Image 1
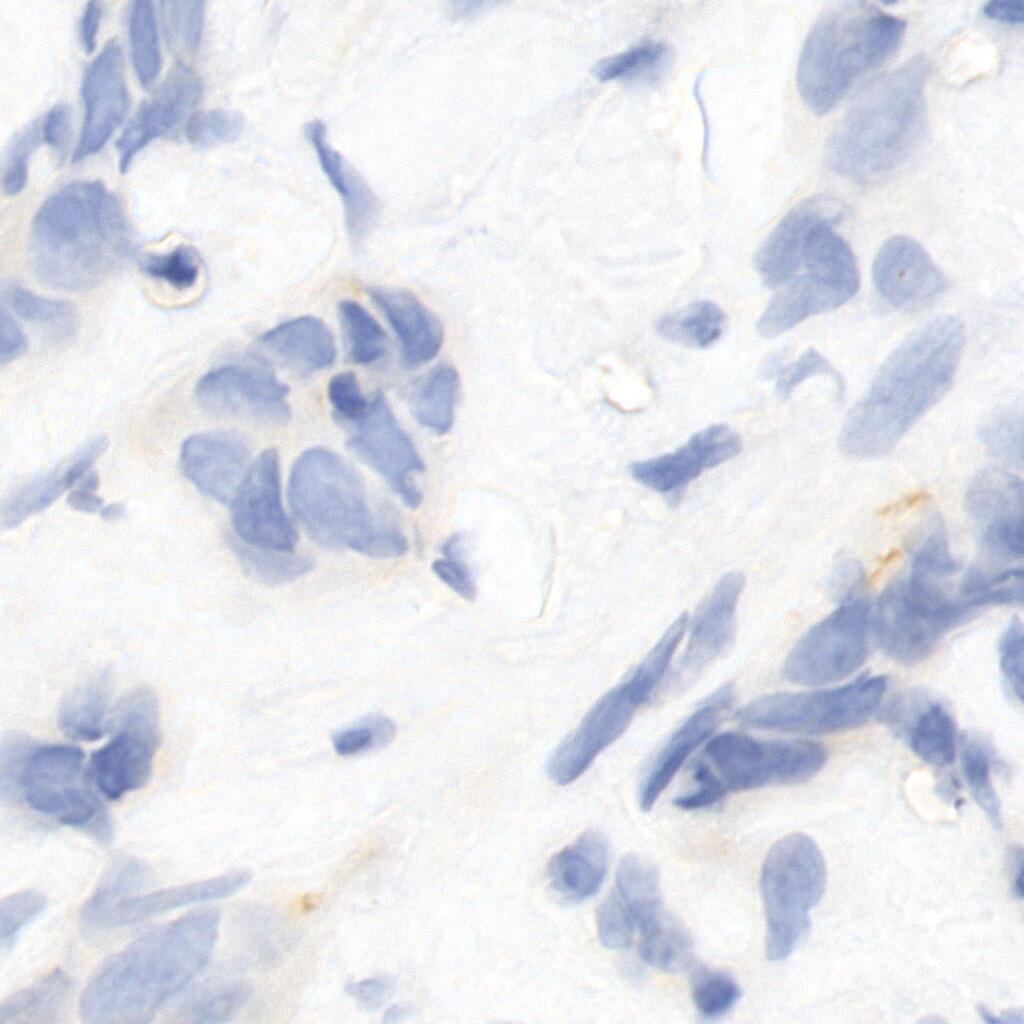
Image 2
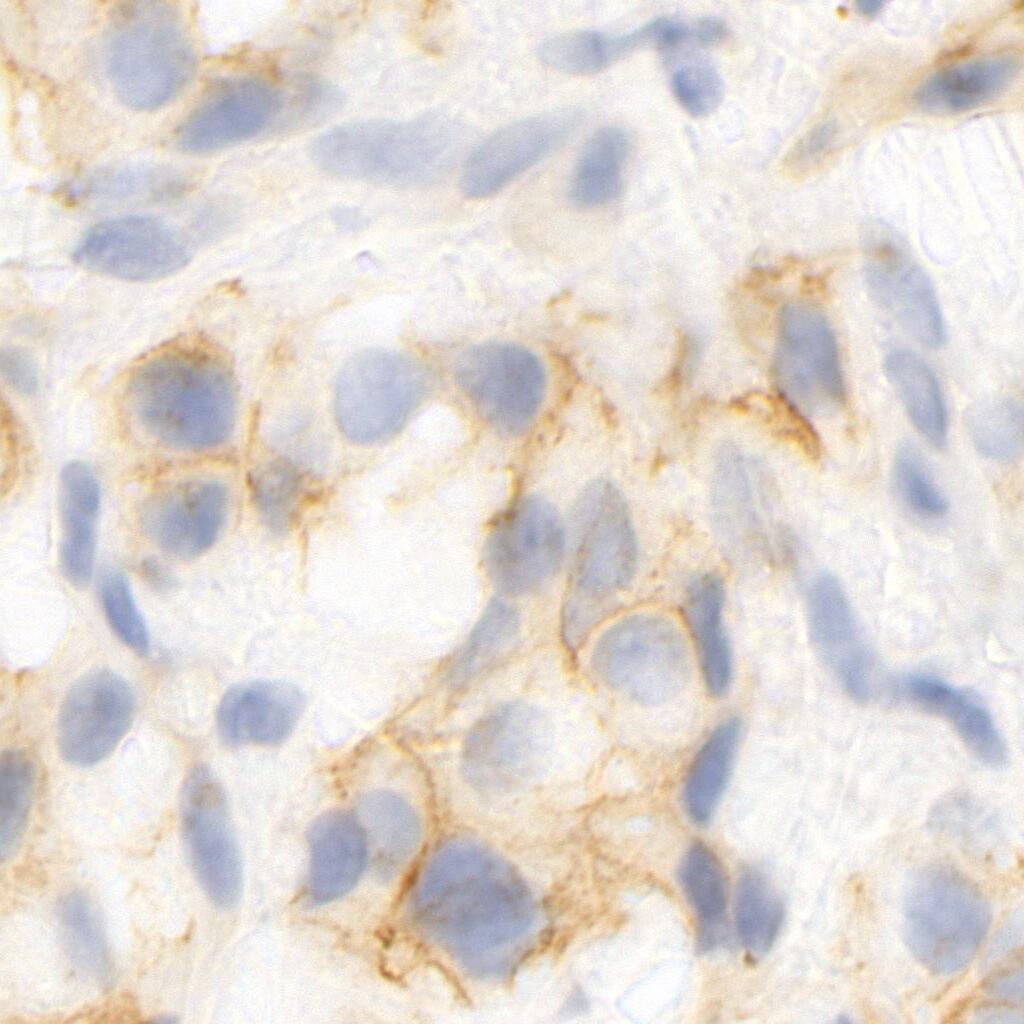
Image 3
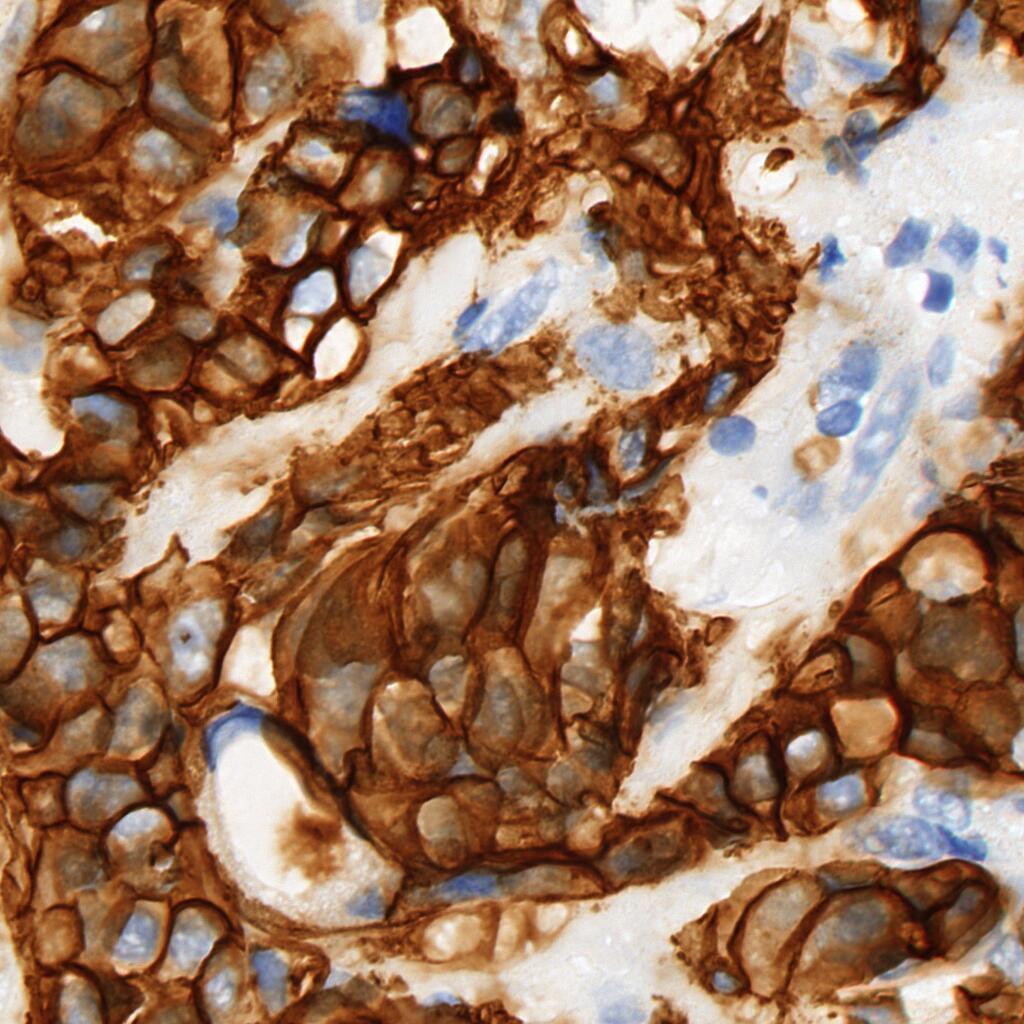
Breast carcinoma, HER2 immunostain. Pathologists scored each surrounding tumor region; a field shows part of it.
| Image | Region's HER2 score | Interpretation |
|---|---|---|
| 1 | 0 | negative |
| 2 | 1+ | negative |
| 3 | 3+ | positive |